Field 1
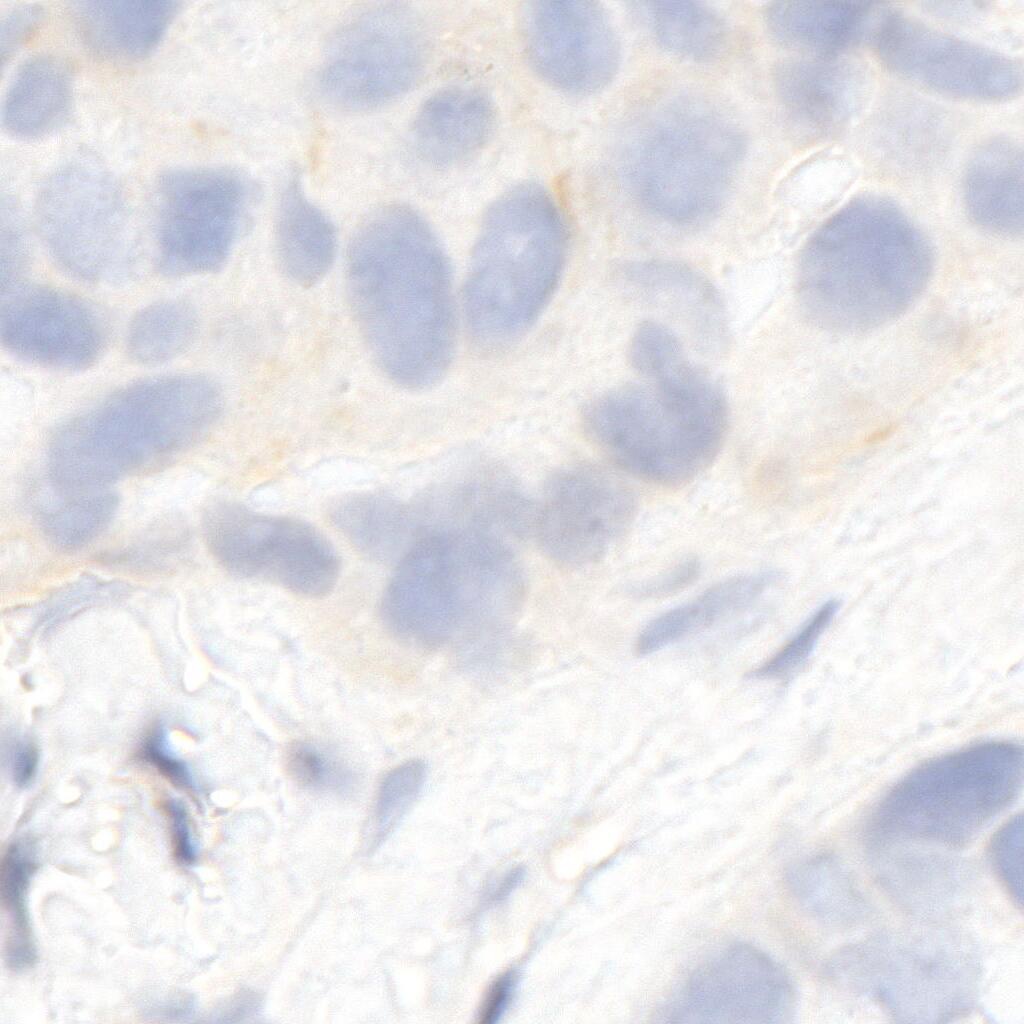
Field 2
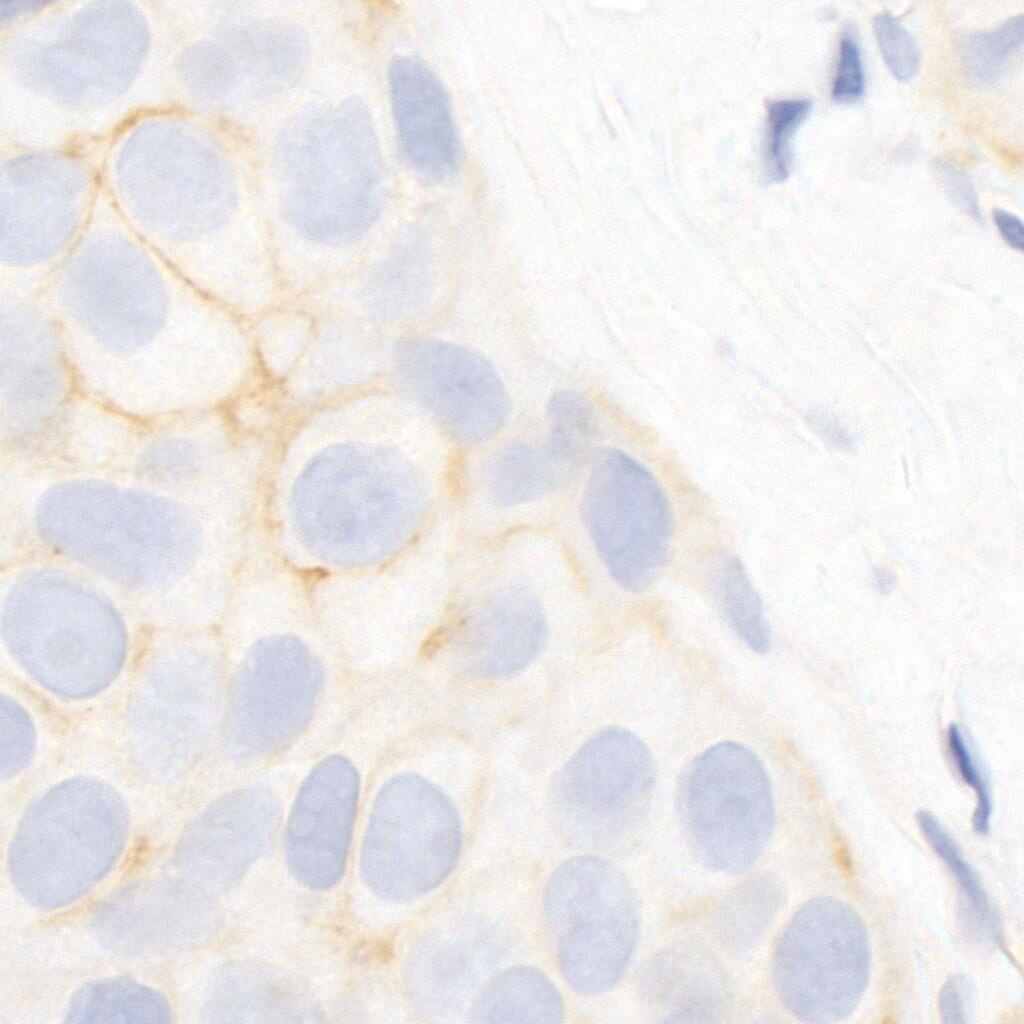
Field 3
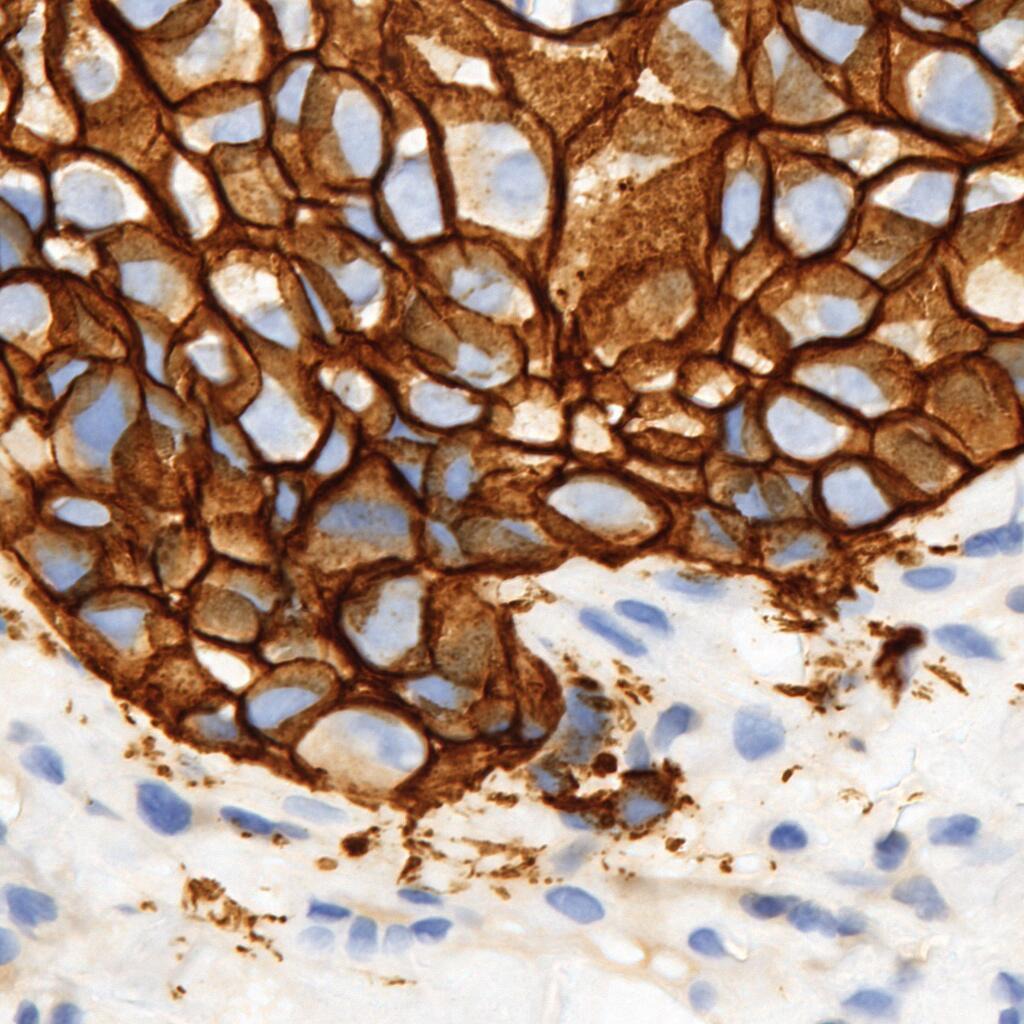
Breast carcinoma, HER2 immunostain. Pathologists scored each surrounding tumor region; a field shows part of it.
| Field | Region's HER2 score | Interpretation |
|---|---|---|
| 1 | 0 | negative |
| 2 | 1+ | negative |
| 3 | 3+ | positive |